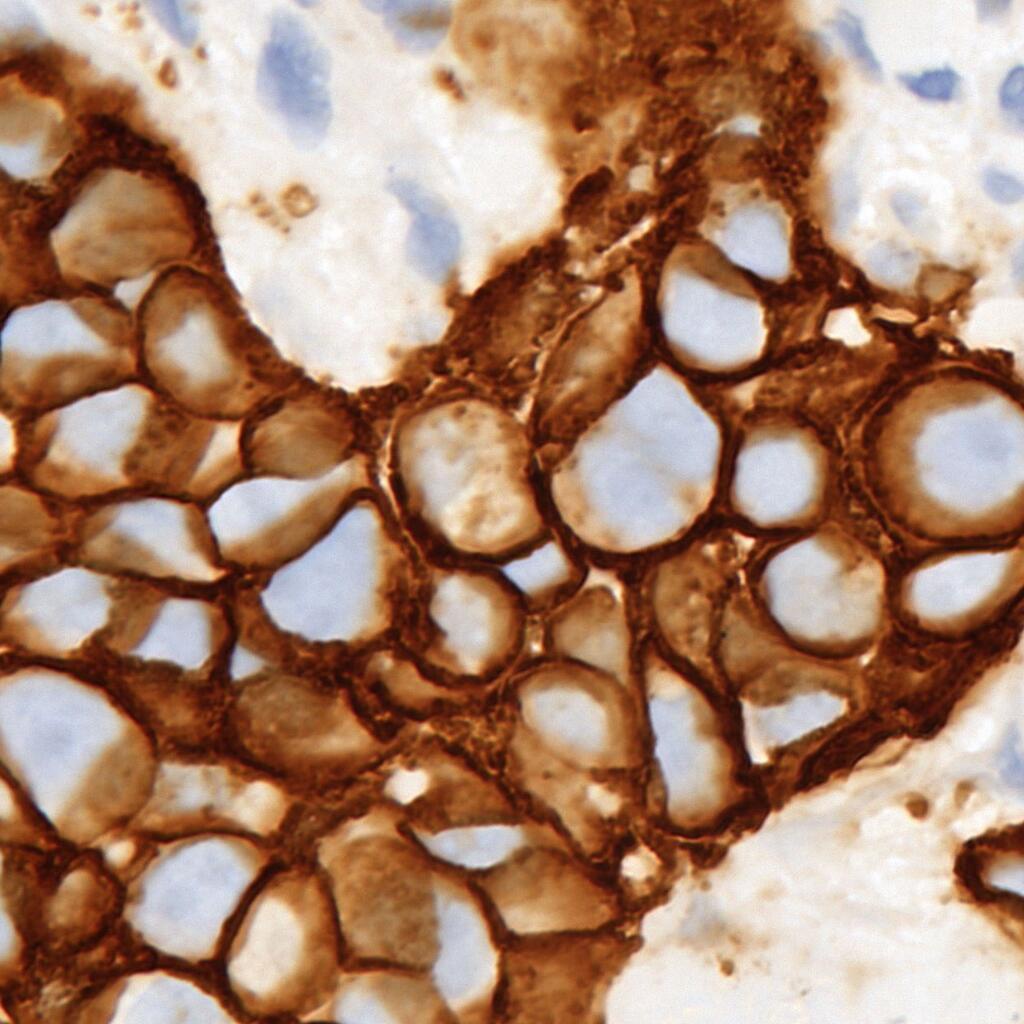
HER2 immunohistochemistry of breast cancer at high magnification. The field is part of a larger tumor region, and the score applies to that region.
Region's HER2 IHC score: 3+
Interpretation: positive